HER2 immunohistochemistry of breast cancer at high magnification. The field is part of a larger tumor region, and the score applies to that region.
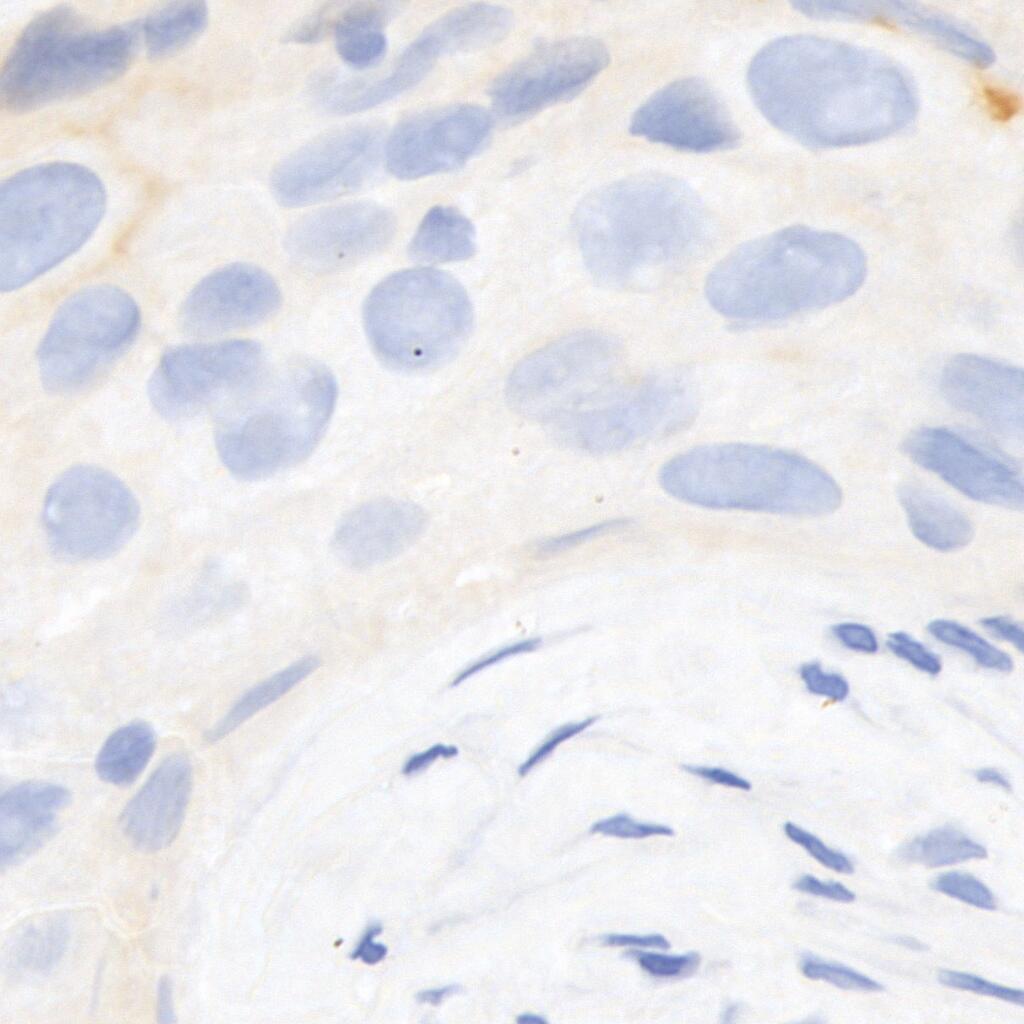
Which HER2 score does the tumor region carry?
Region's HER2 IHC score: 0, negative.